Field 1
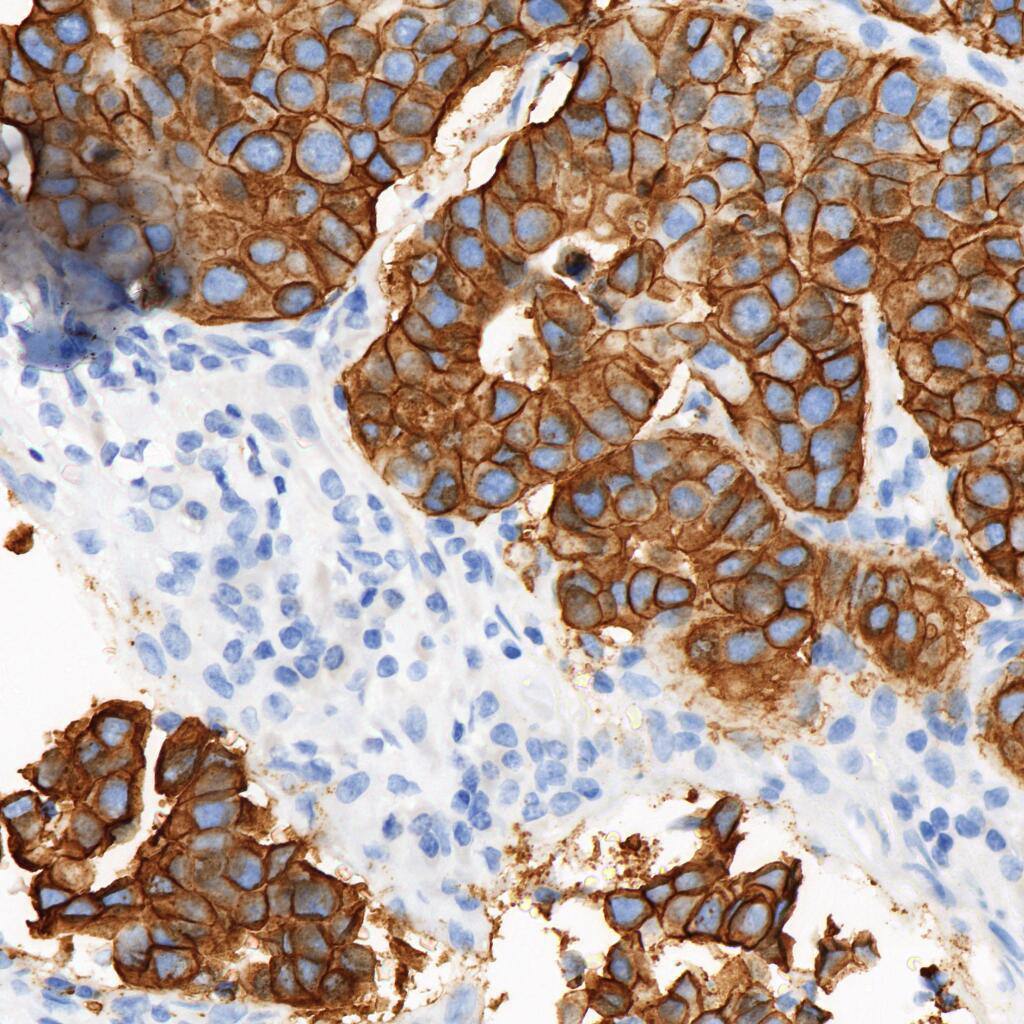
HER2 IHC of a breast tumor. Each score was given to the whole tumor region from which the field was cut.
{"region_her2_ihc_score": "3+", "interpretation": "positive"}
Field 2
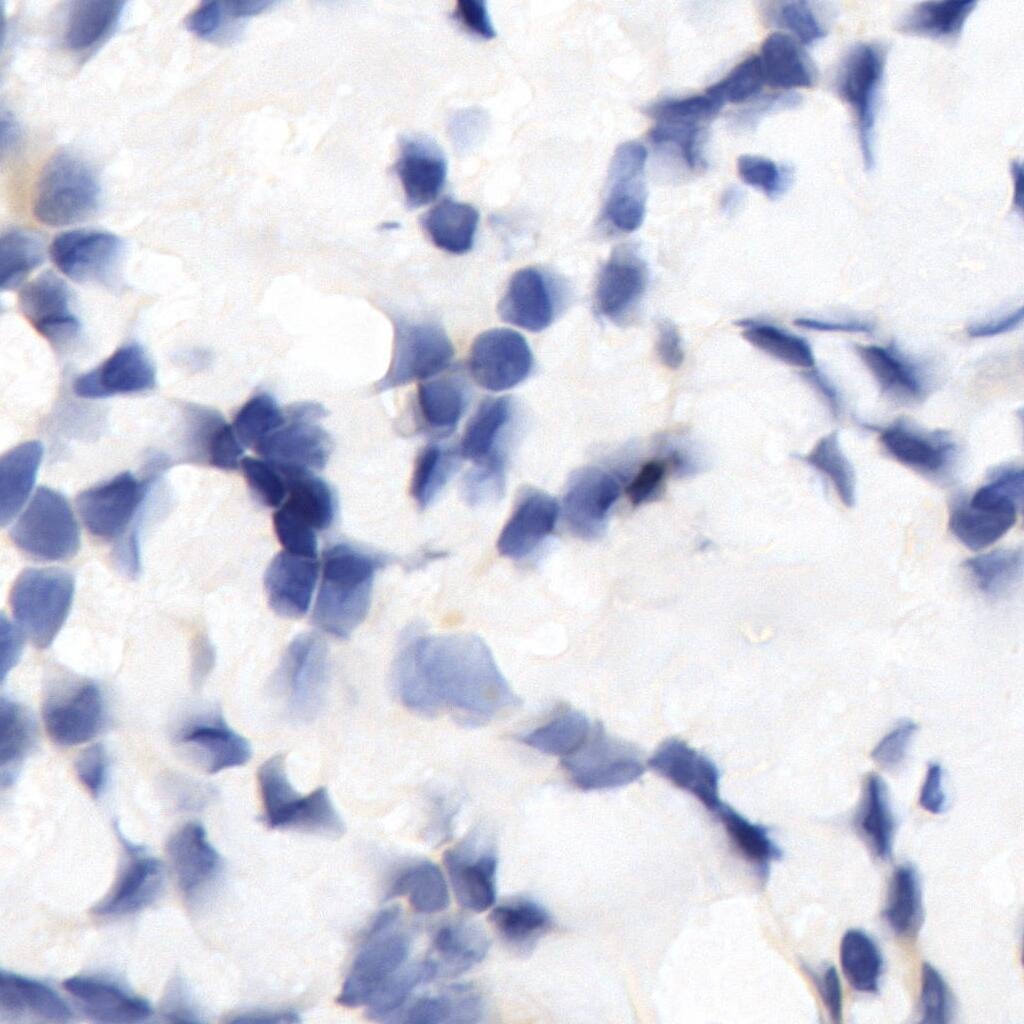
{"region_her2_score": "0", "interpretation": "negative"}